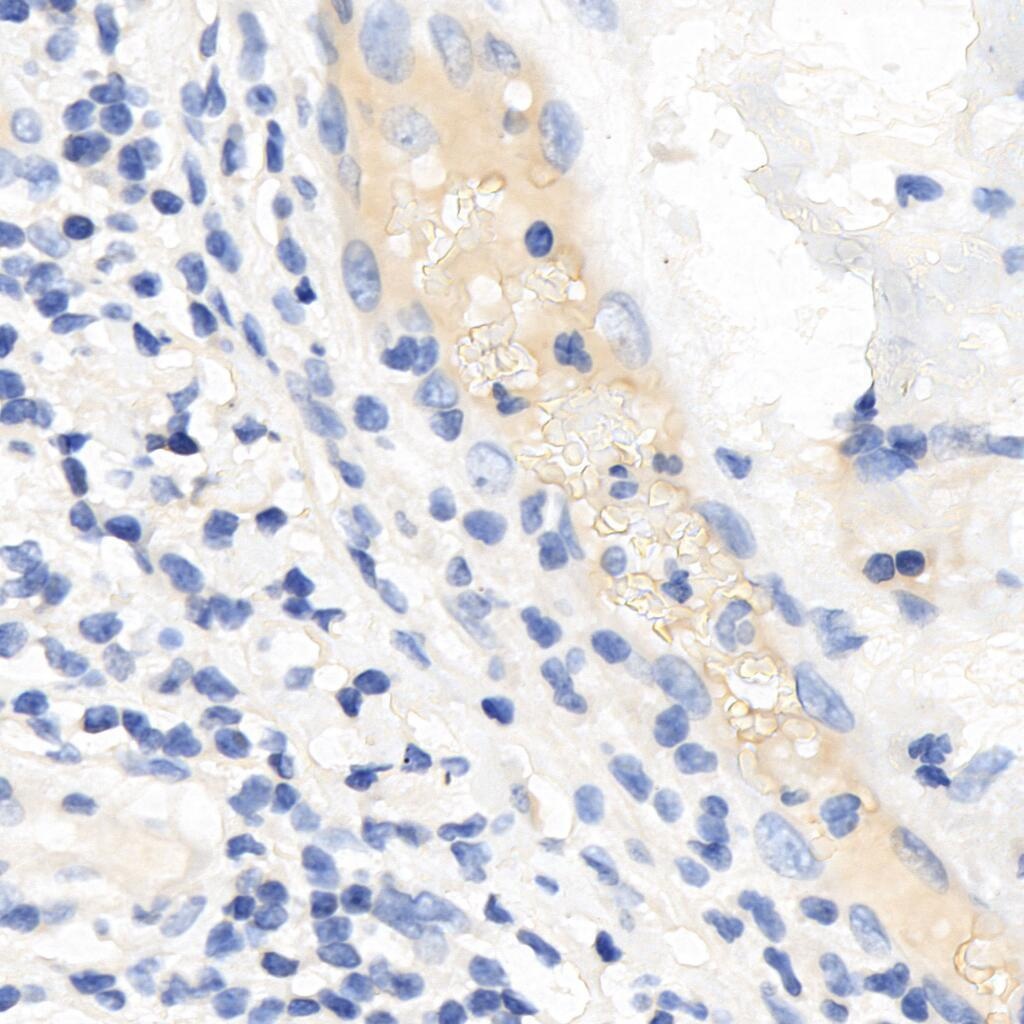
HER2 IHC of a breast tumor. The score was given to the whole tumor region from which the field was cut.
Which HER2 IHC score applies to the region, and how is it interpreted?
IHC score of the tumor region: 0 (negative).